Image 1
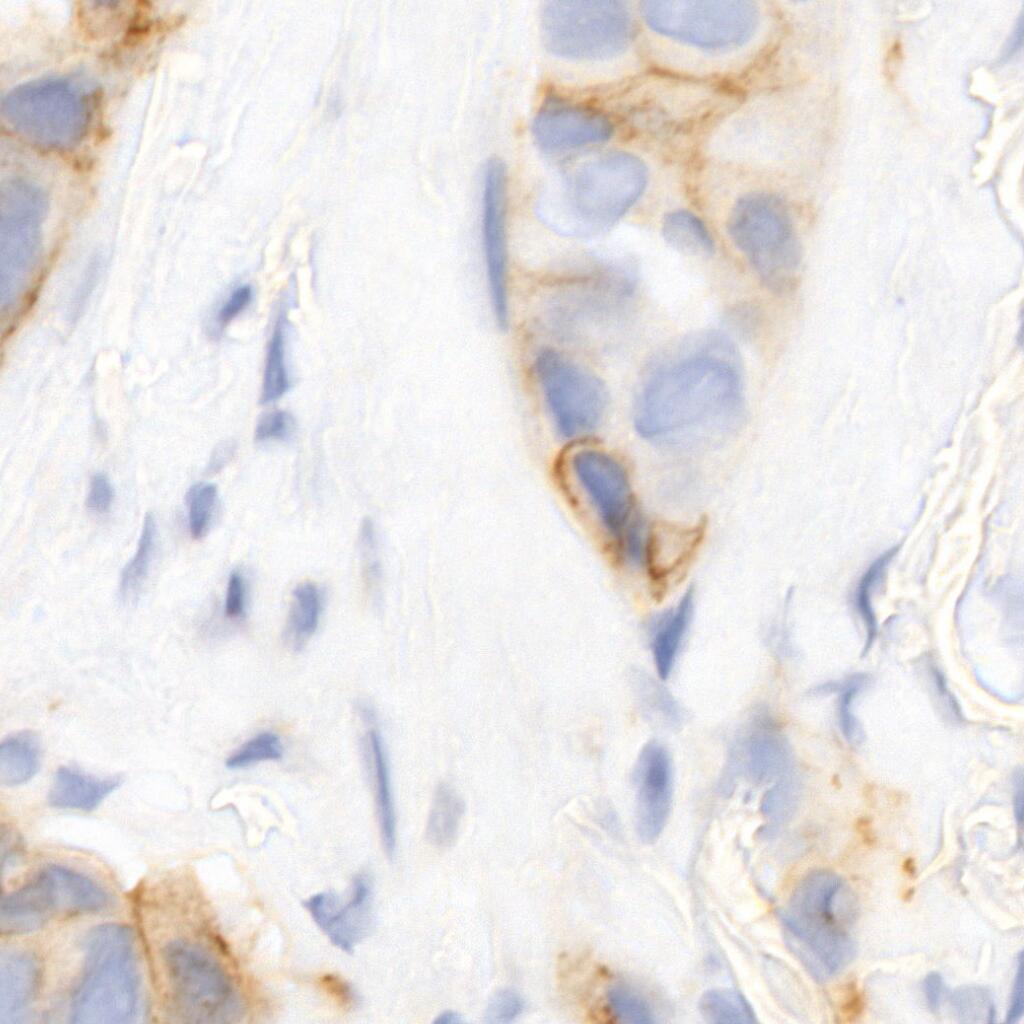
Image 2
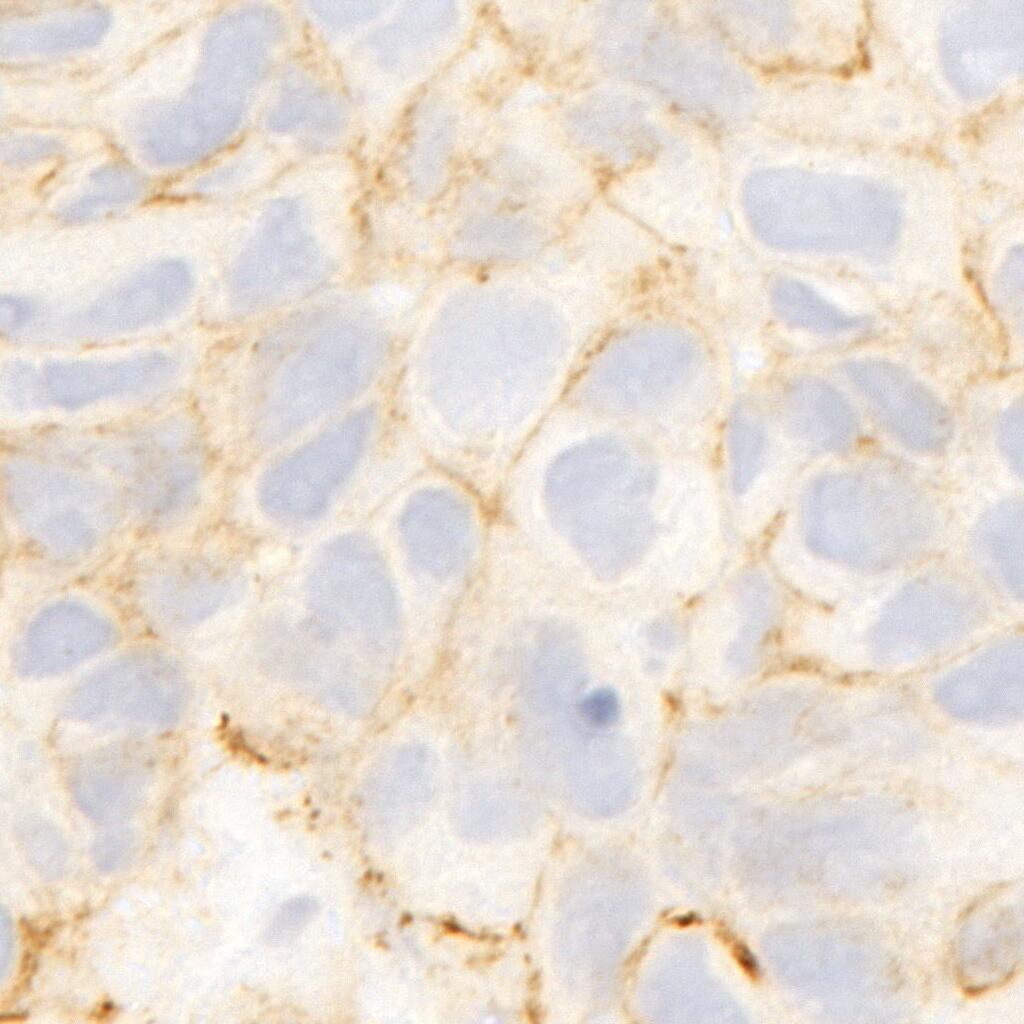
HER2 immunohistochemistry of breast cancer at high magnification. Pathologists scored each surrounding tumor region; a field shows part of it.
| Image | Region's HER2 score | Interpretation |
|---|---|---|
| 1 | 1+ | negative |
| 2 | 1+ | negative |